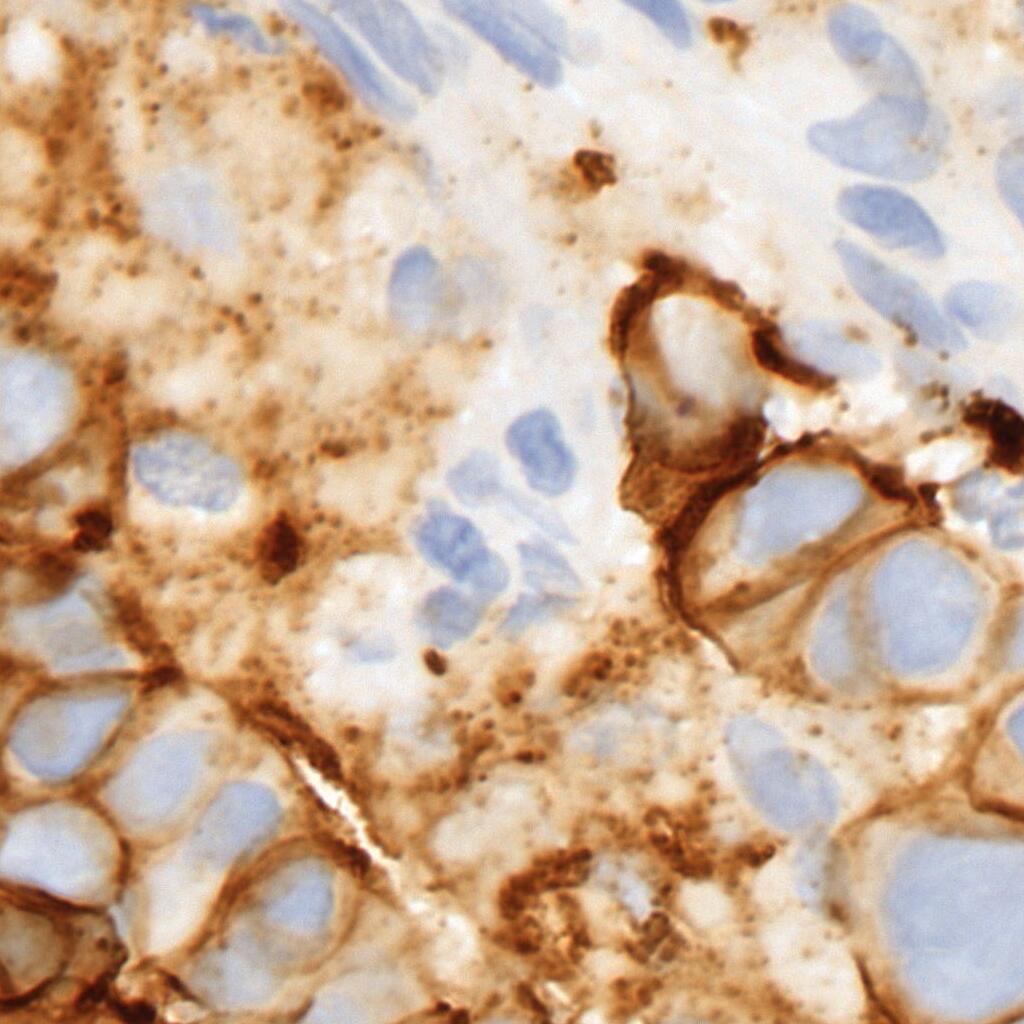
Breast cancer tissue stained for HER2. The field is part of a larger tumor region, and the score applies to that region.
The region scores 3+, which is positive.